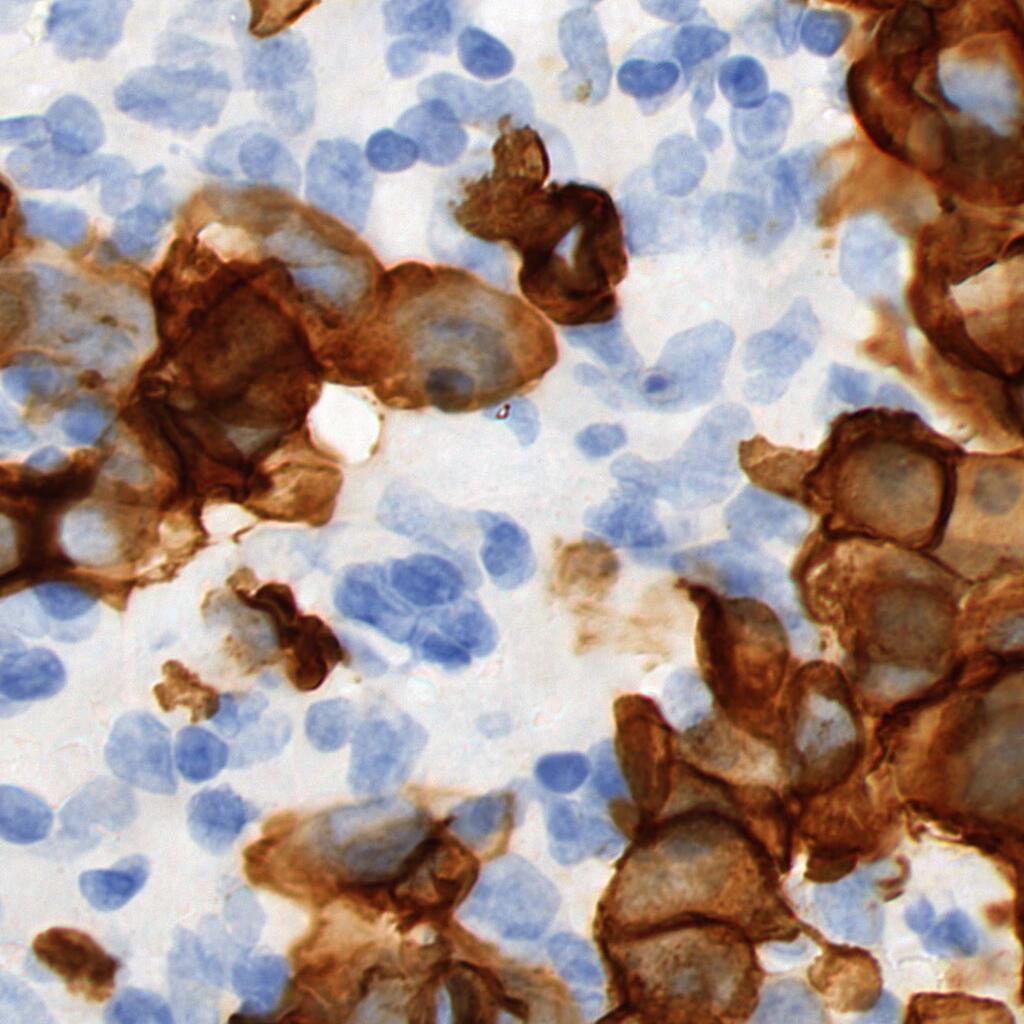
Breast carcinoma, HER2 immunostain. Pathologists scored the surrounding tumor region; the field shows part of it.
HER2 score of the region: 3+
Interpretation: positive